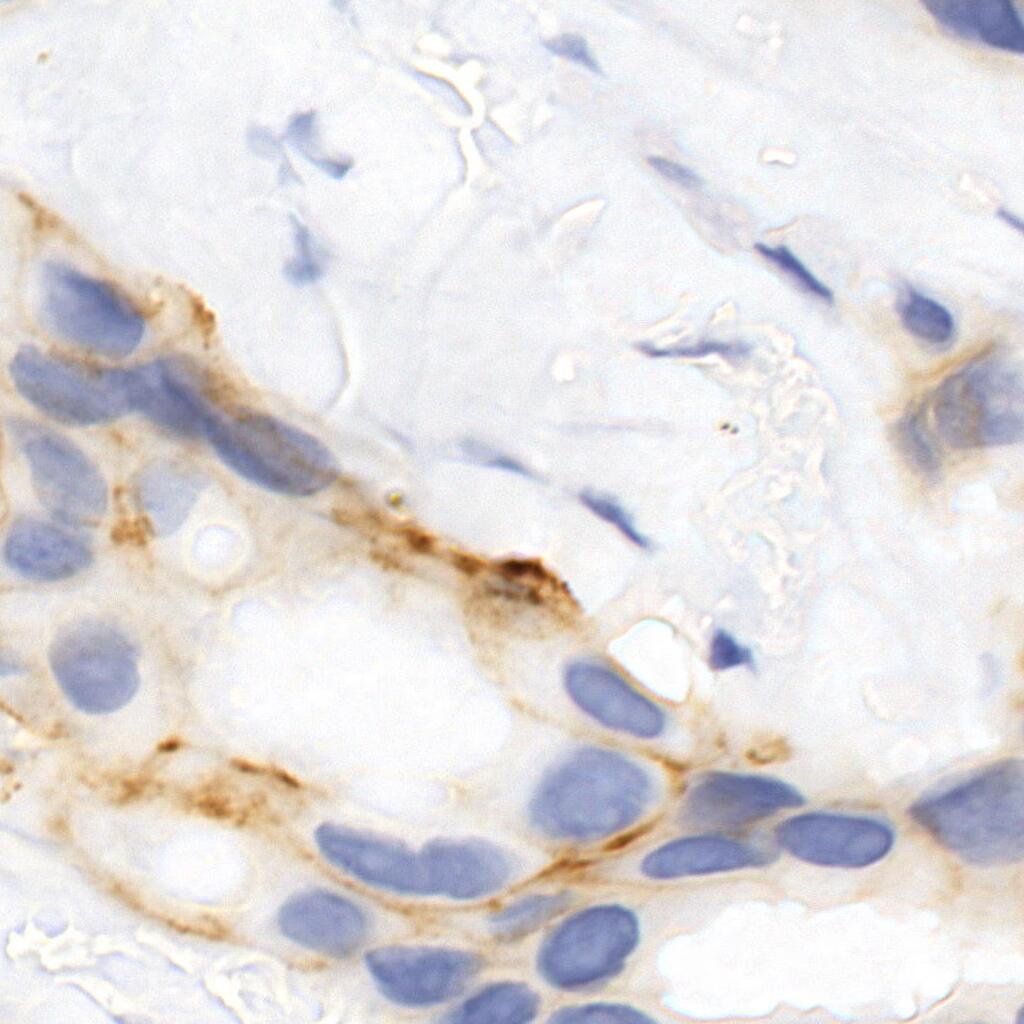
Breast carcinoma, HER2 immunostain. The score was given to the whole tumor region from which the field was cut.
IHC score of the tumor region: 1+
Interpretation: negative